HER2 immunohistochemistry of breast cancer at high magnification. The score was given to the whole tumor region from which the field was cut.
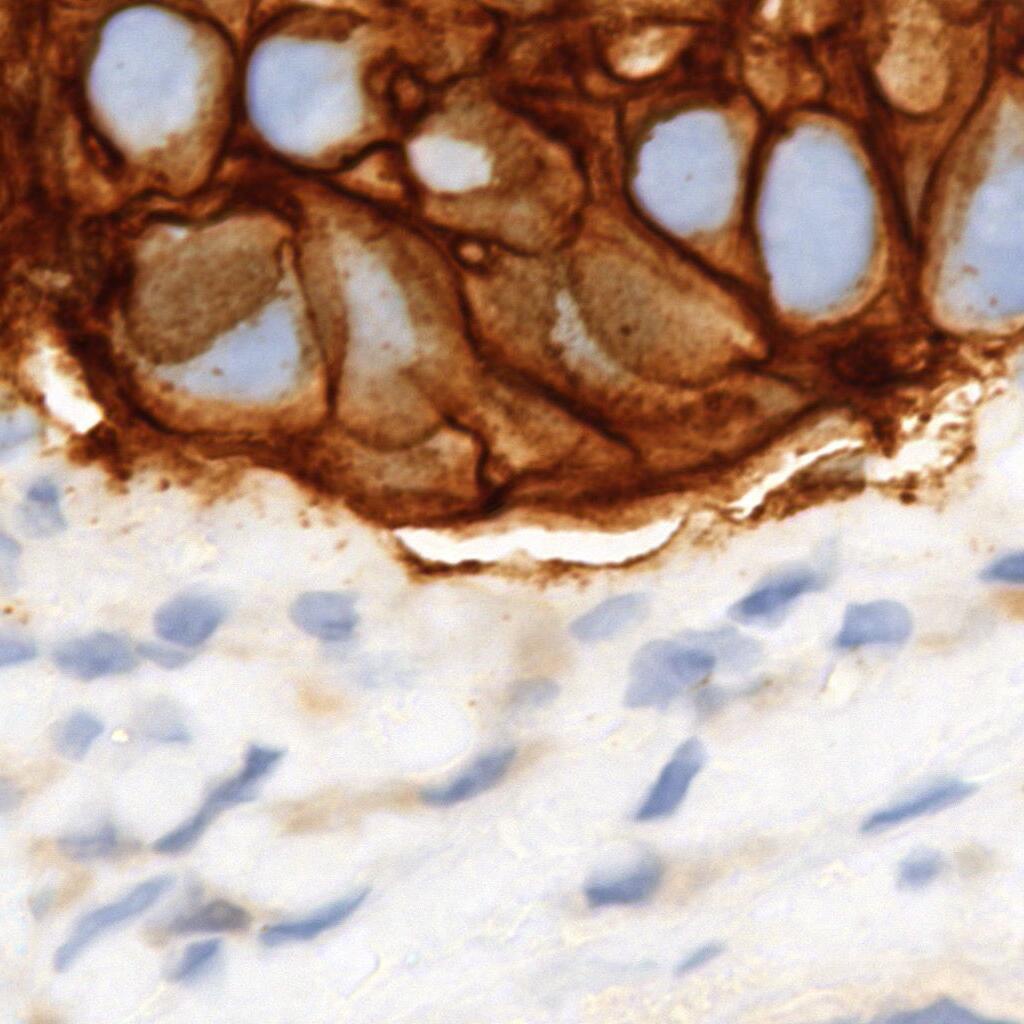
{"region_her2_ihc_score": "3+", "interpretation": "positive"}